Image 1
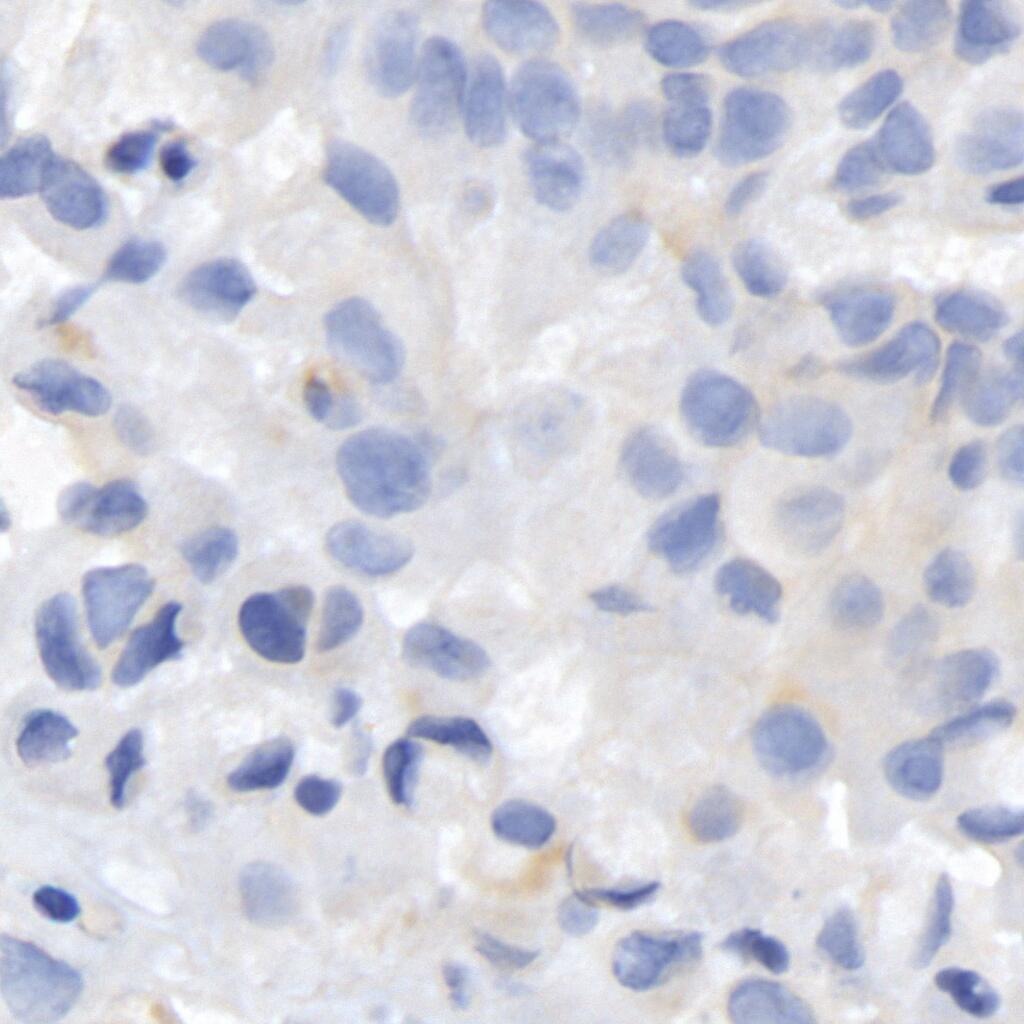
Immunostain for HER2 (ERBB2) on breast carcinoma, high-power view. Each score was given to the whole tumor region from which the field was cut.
HER2 score of the region: 0
Interpretation: negative
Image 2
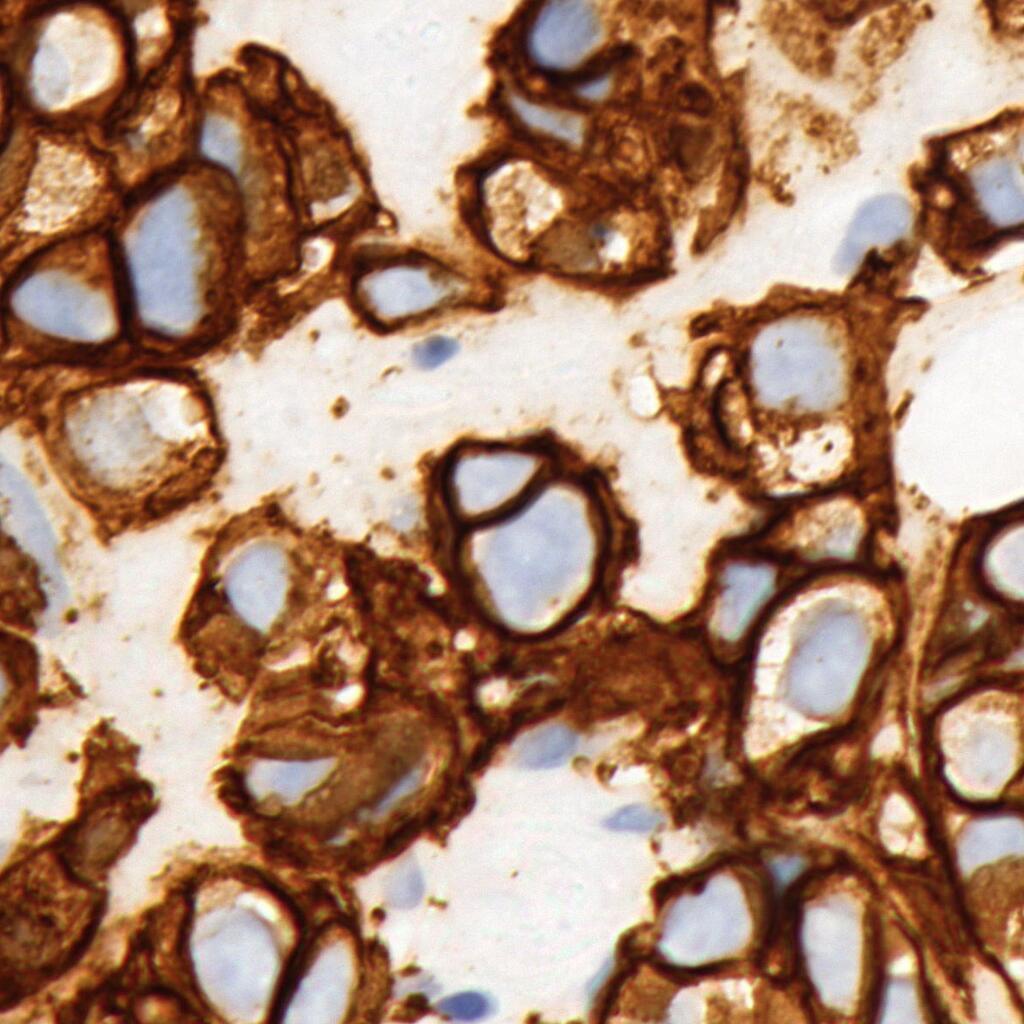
IHC score of the tumor region: 3+
Interpretation: positive
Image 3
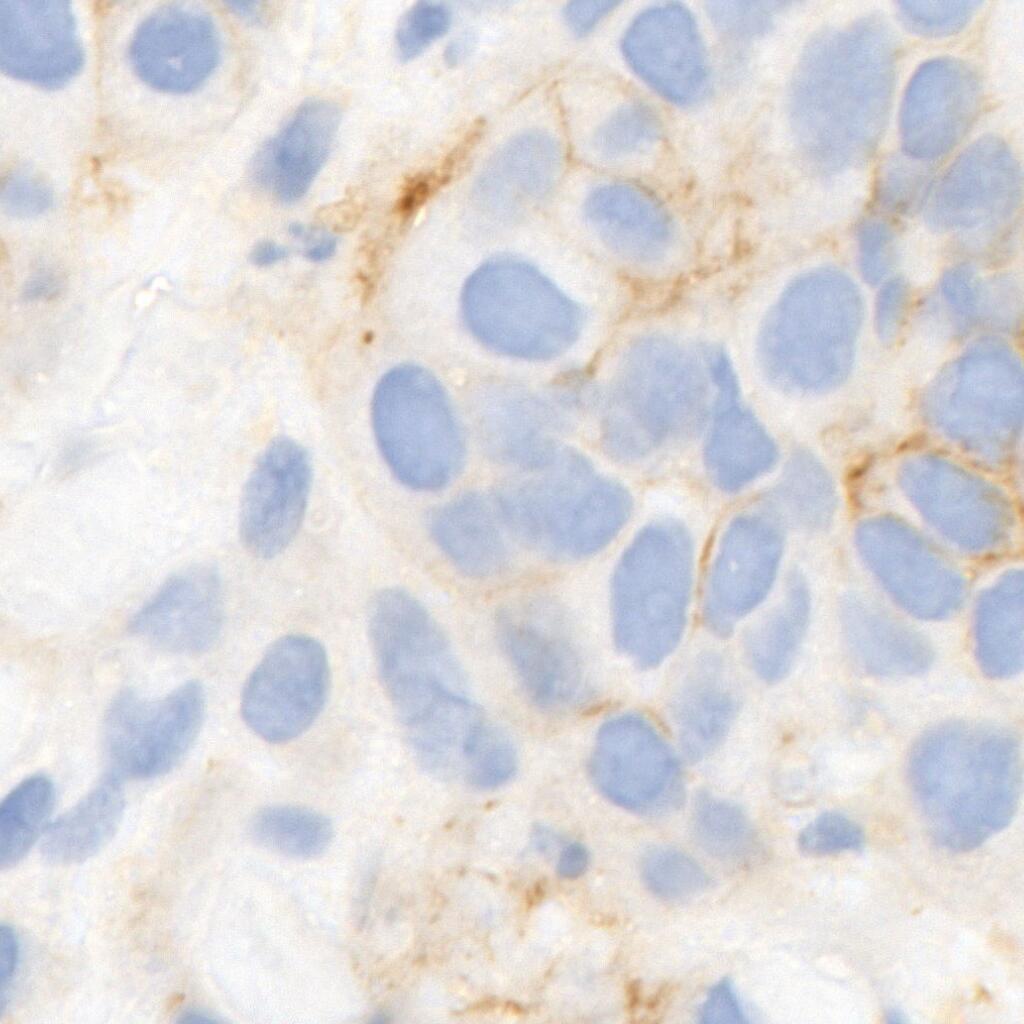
HER2 score of the region: 1+
Interpretation: negative